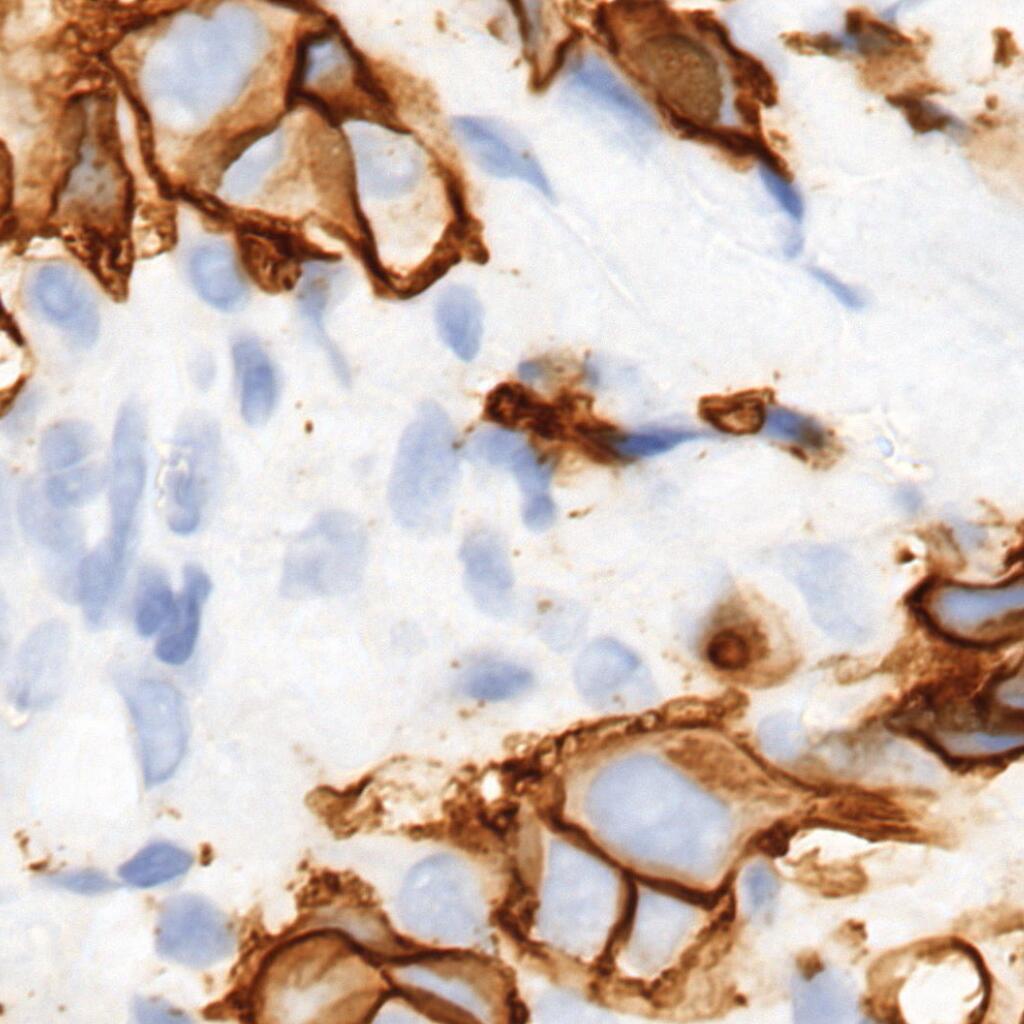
Immunostain for HER2 (ERBB2) on breast carcinoma, high-power view.
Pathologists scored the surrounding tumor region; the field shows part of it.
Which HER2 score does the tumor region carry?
HER2 score of the region: 3+ (positive). One field does not decide a patient's score, which is read over all tumor cells in the specimen.